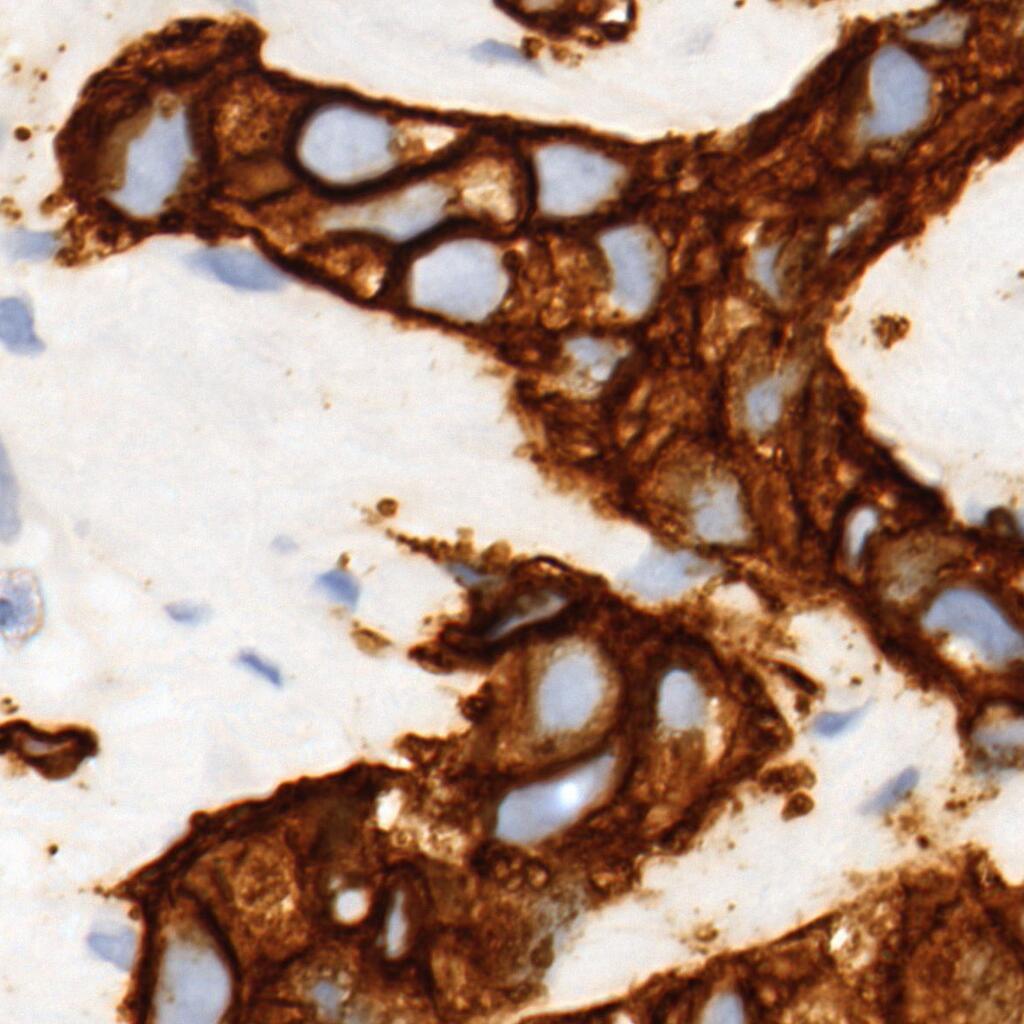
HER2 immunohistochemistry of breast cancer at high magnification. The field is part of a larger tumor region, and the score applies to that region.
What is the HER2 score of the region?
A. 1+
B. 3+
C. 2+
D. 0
B. 3+